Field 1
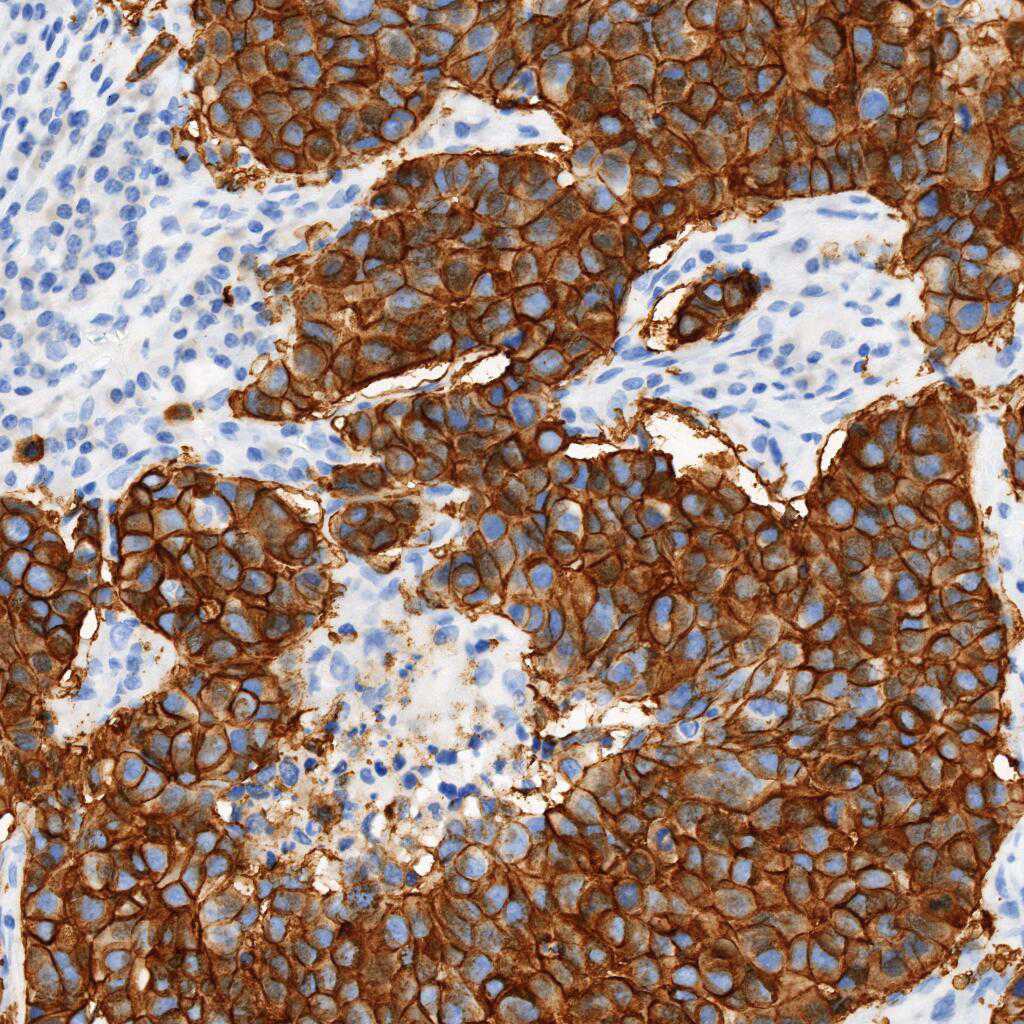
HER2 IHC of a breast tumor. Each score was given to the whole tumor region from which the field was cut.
Region's HER2 IHC score: 3+, positive. A patient's HER2 score is read over the whole tumor, not one field.
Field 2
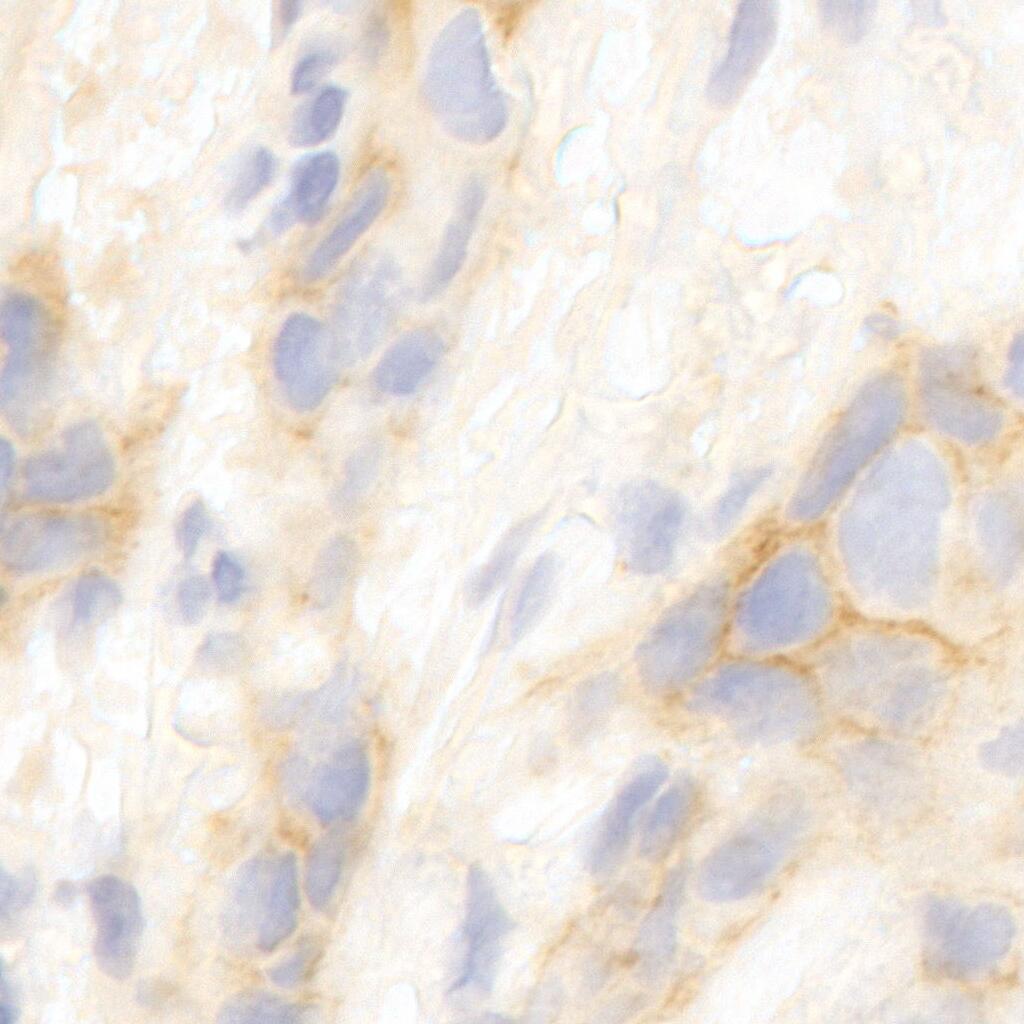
The region scores 1+, which is negative.
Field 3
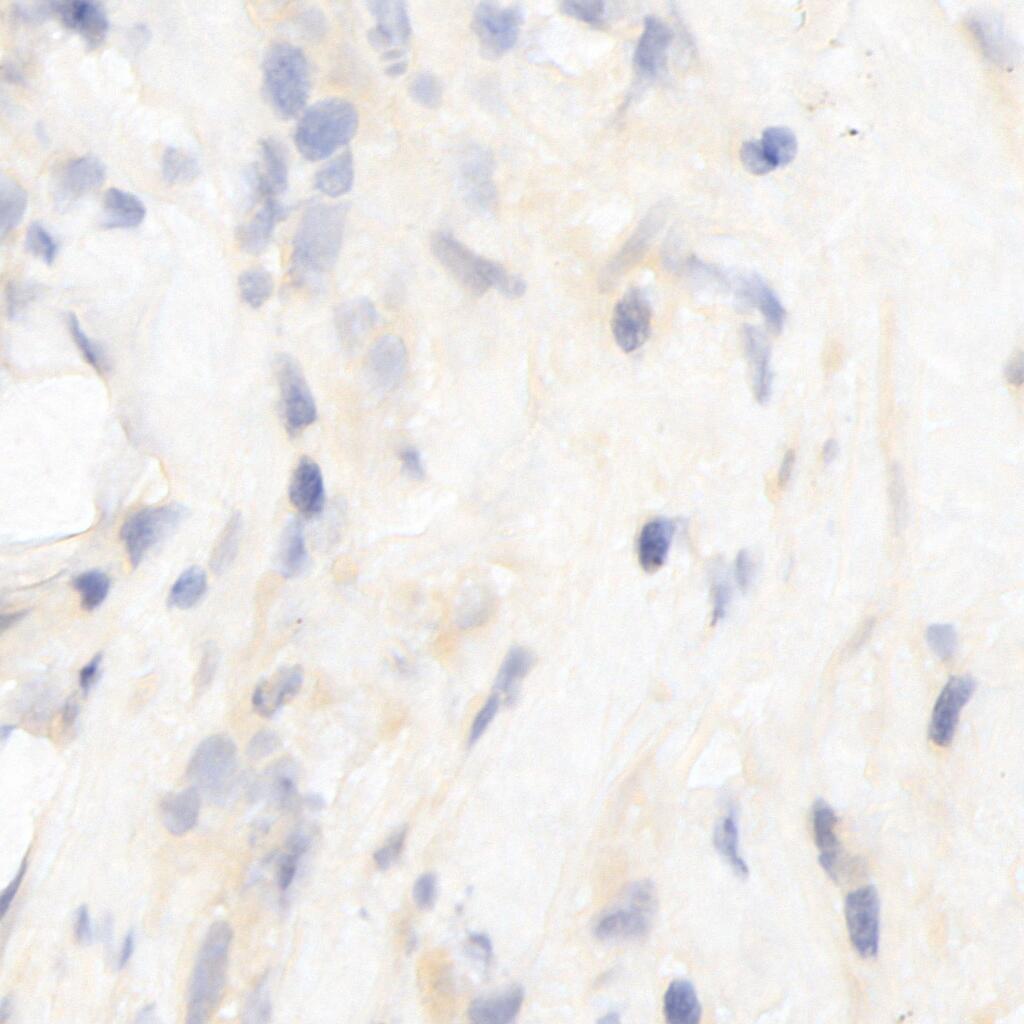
IHC score of the tumor region: 0 (negative).